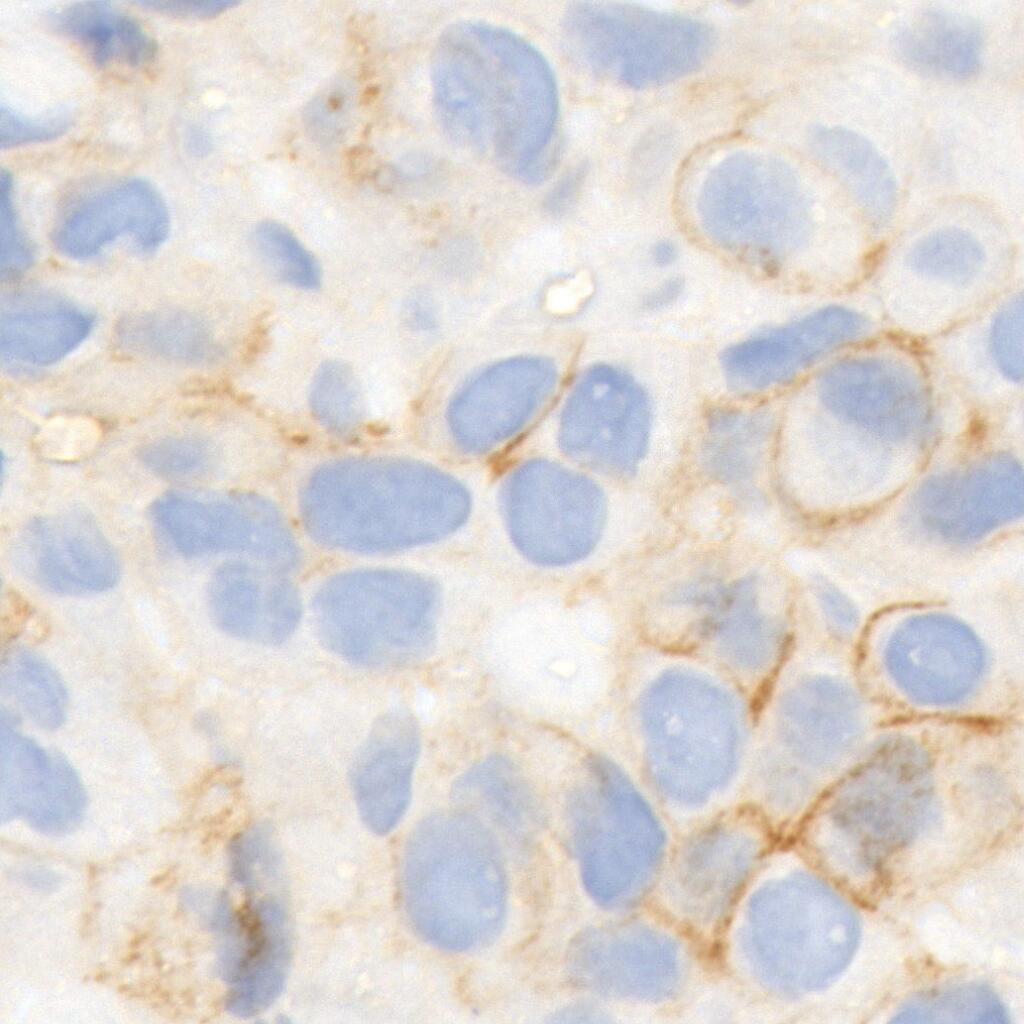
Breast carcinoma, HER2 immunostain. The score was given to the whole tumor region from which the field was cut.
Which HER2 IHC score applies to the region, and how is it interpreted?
The region is negative for HER2 by immunohistochemistry (score 1+). A patient's HER2 score is read over the whole tumor, not one field.